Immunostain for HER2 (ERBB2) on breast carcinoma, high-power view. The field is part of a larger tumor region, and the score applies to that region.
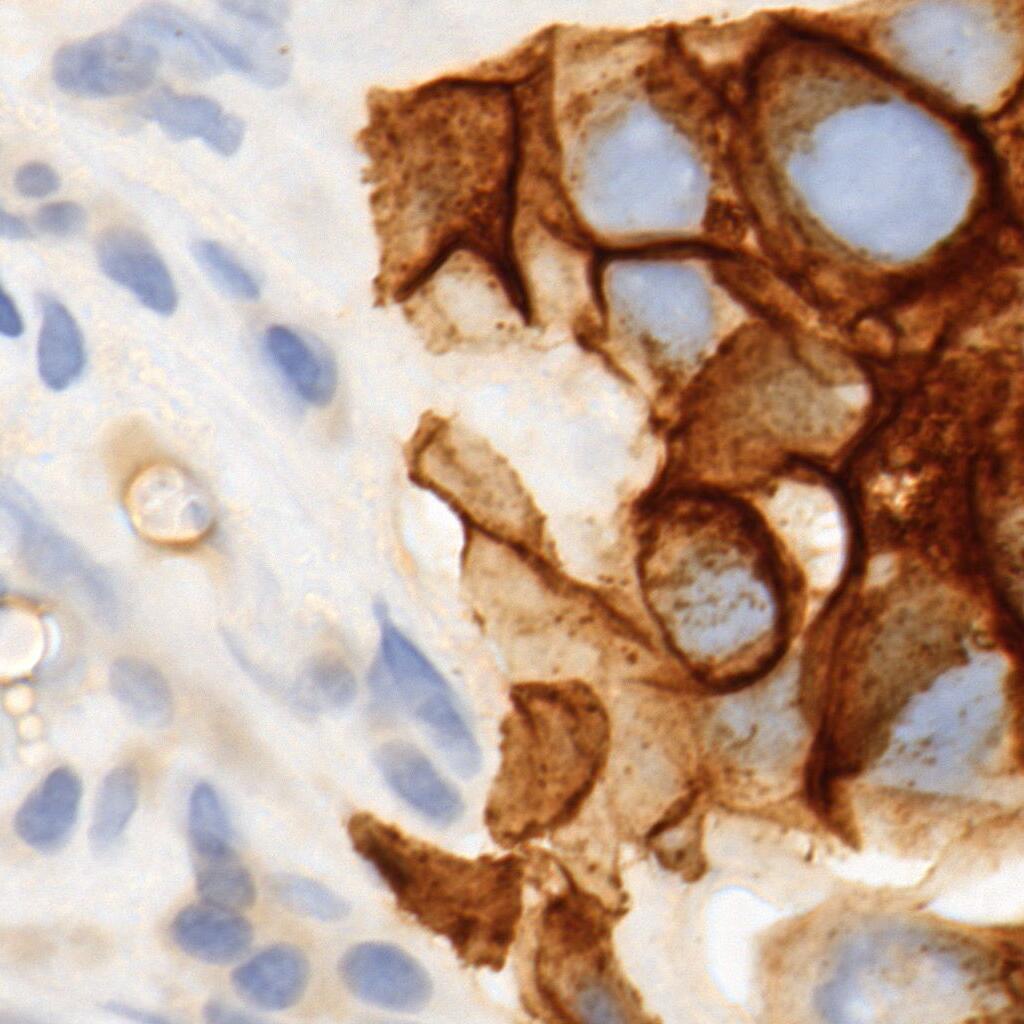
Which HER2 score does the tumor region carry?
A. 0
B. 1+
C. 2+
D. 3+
D. 3+